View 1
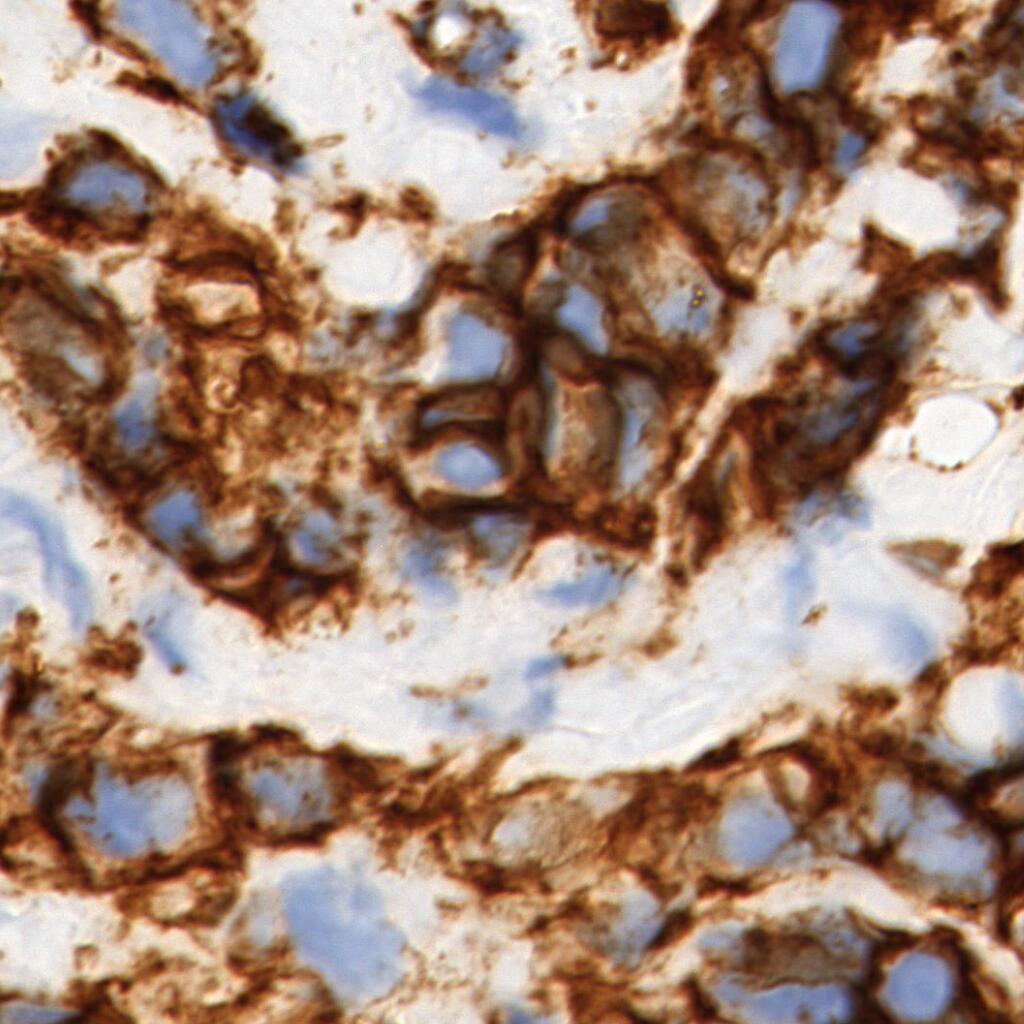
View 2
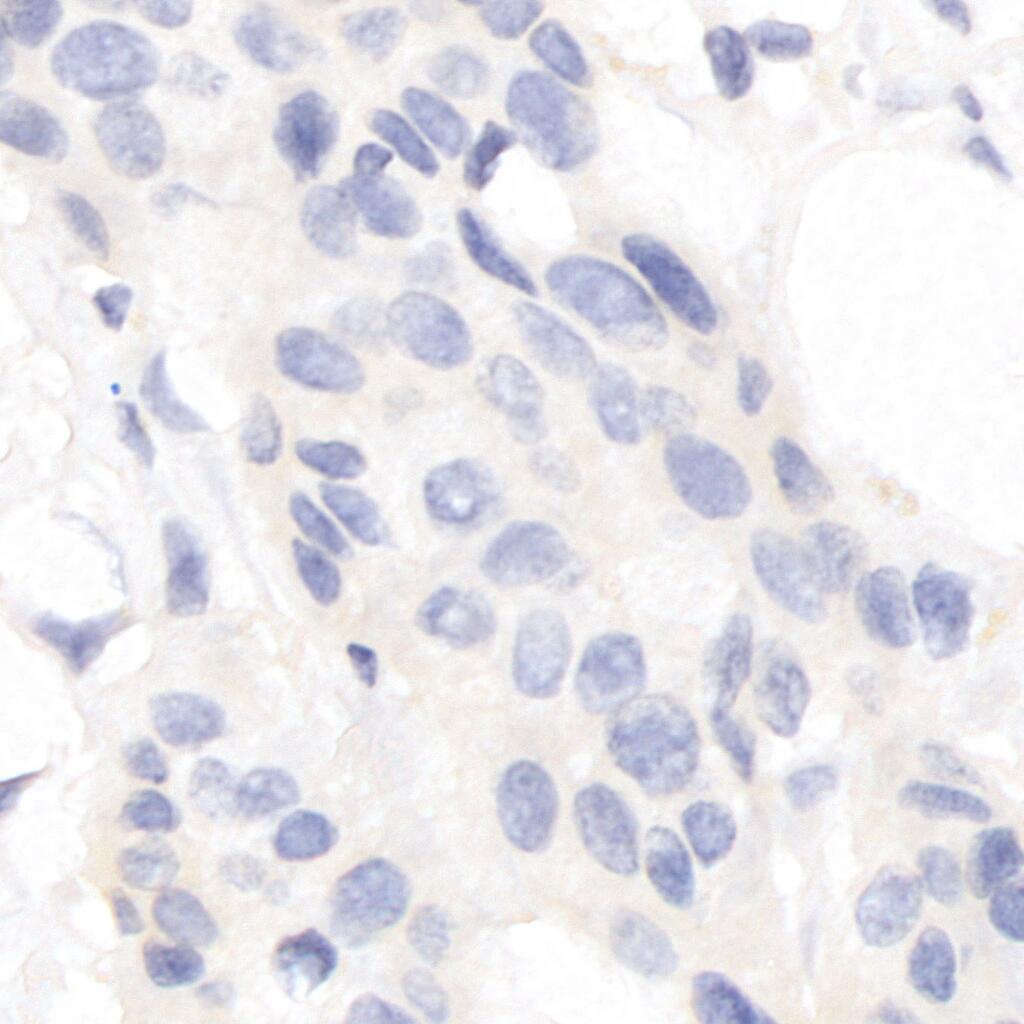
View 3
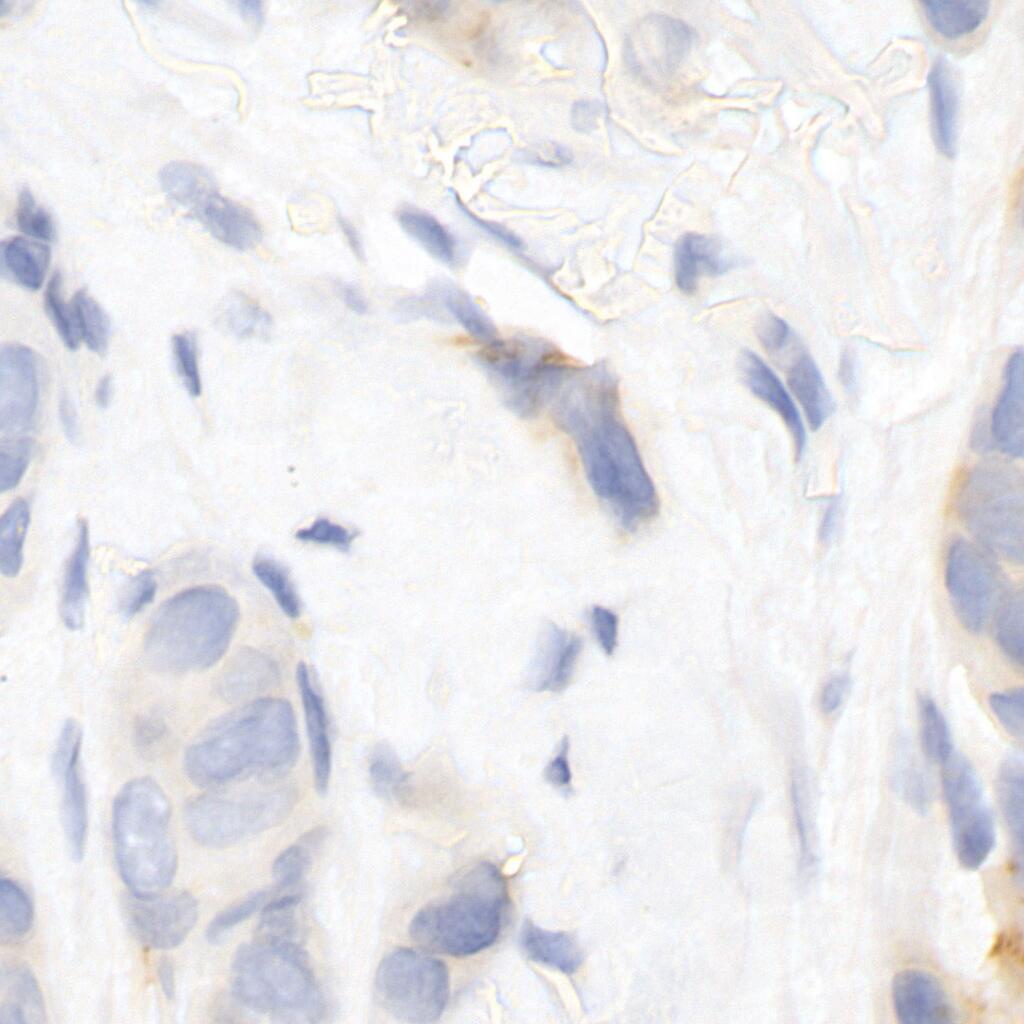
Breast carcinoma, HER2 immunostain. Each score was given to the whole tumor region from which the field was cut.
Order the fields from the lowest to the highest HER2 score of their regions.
View 2 (0), View 3 (1+), View 1 (3+).
View 1: positive.
View 2: negative.
View 3: negative.